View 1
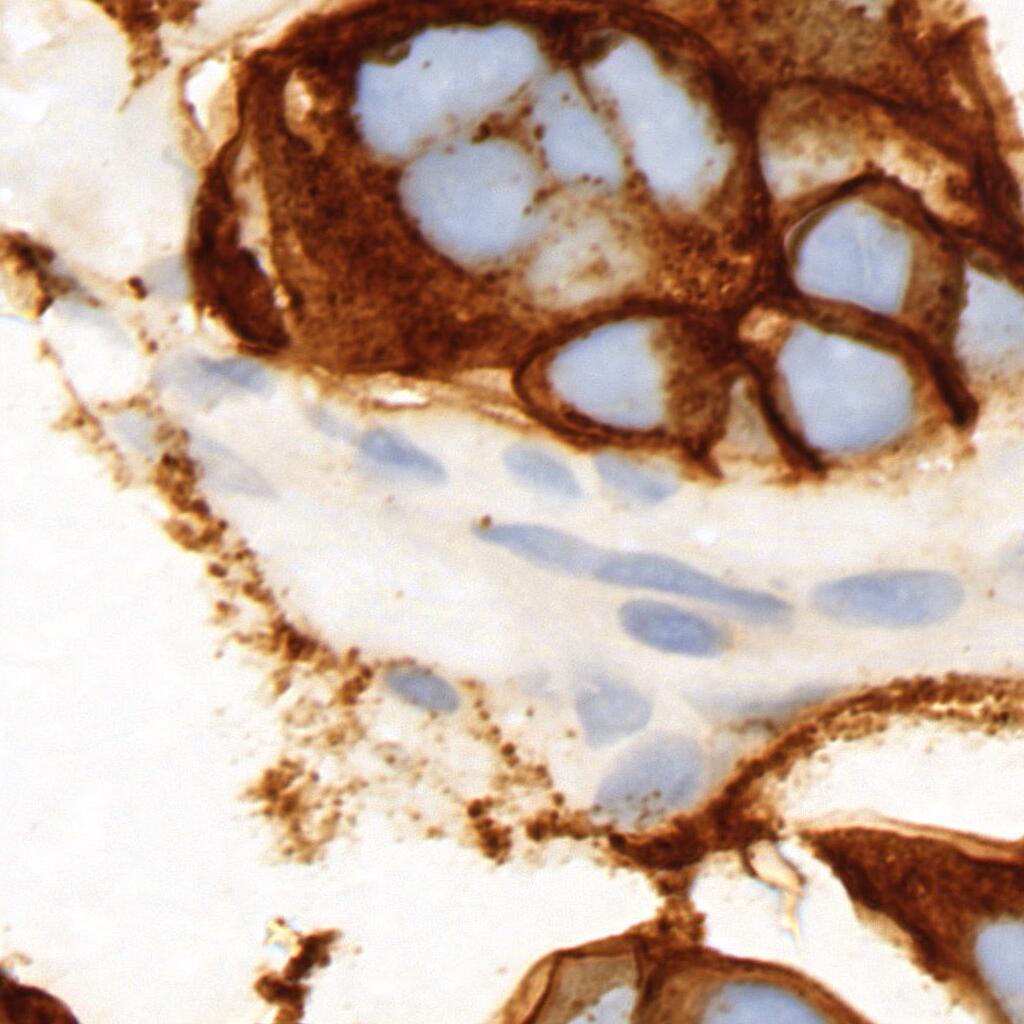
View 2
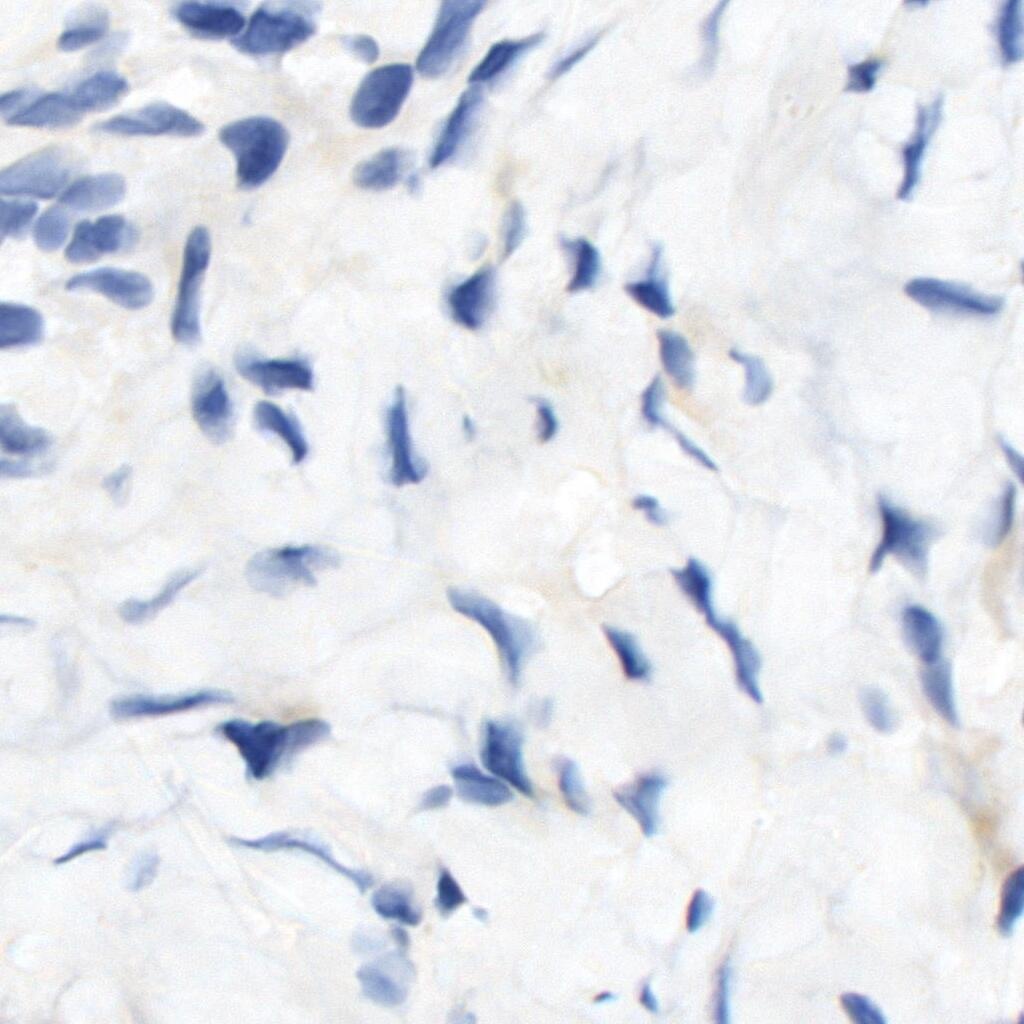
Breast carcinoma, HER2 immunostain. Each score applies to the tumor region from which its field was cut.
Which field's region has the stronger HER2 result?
The region of View 1 (3+) scores higher than the region of View 2 (0).
View 1: positive.
View 2: negative.